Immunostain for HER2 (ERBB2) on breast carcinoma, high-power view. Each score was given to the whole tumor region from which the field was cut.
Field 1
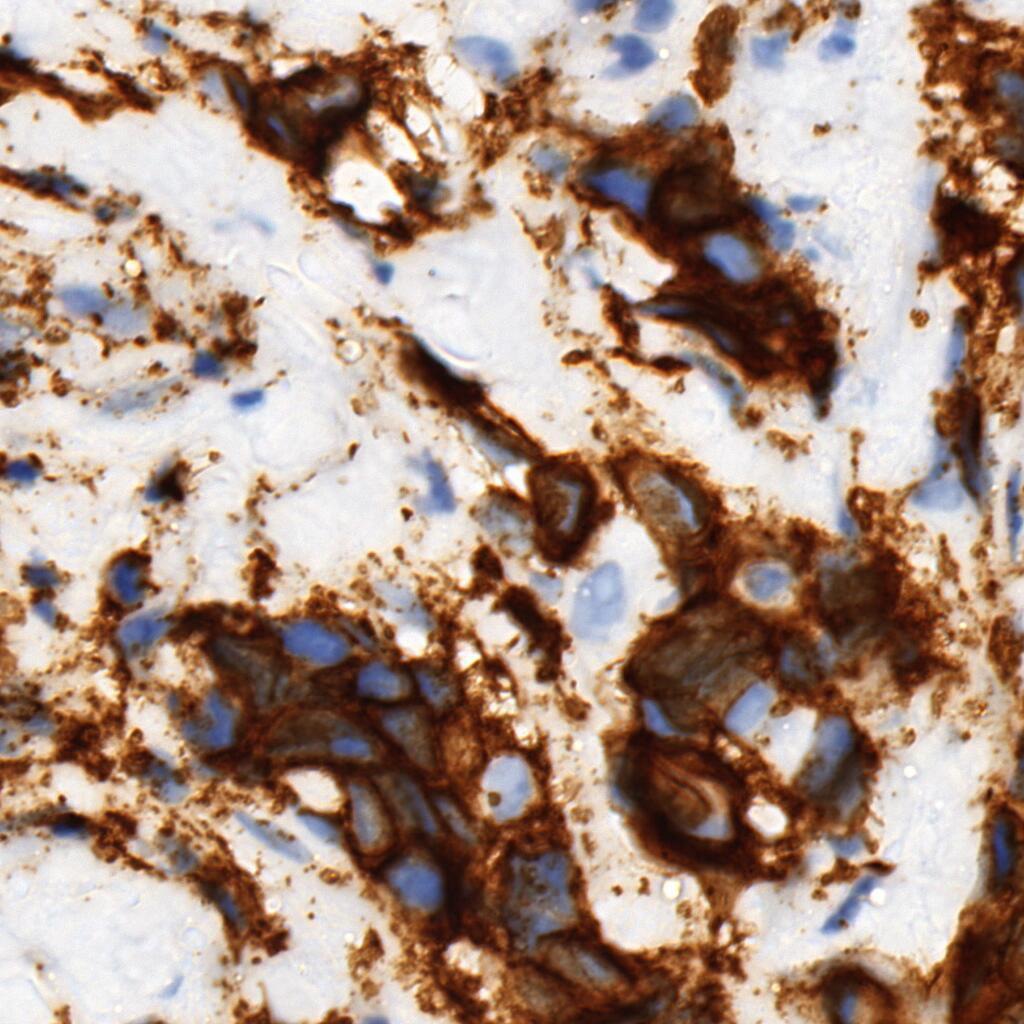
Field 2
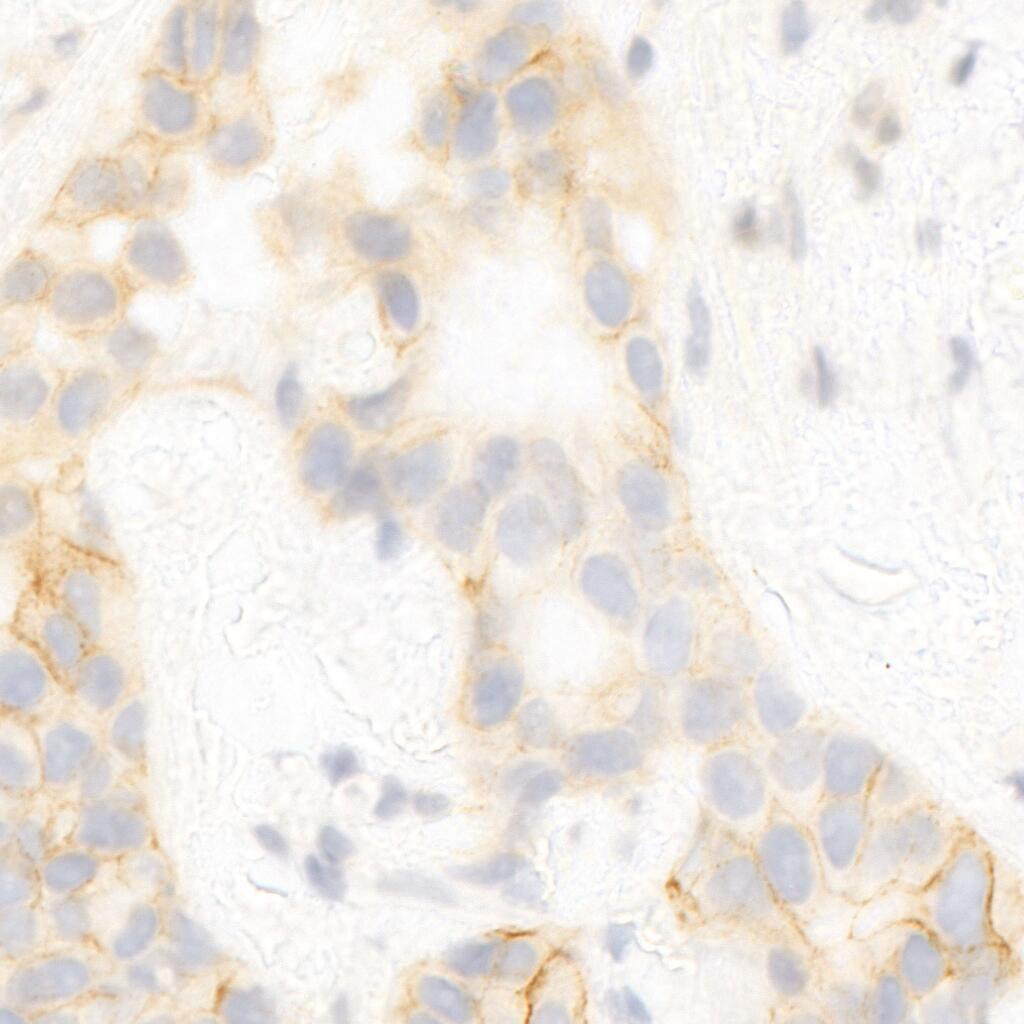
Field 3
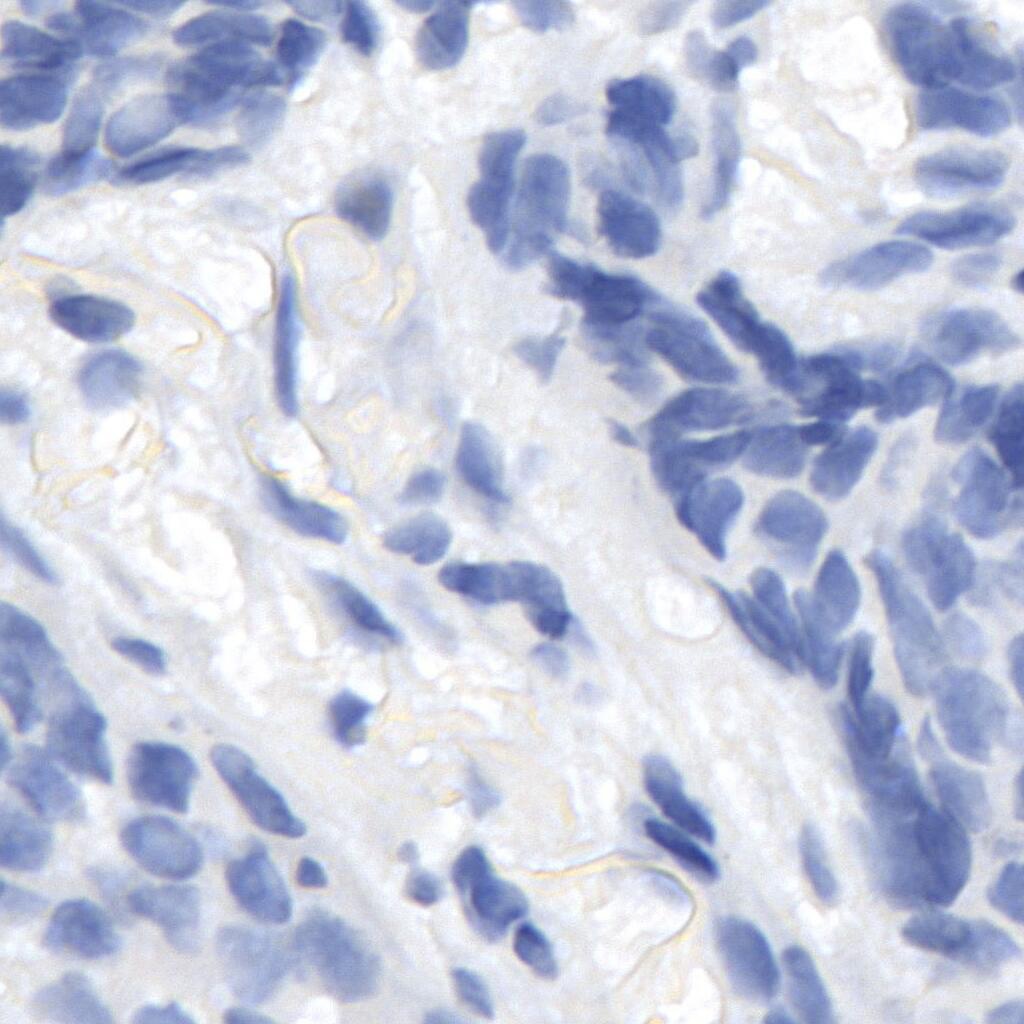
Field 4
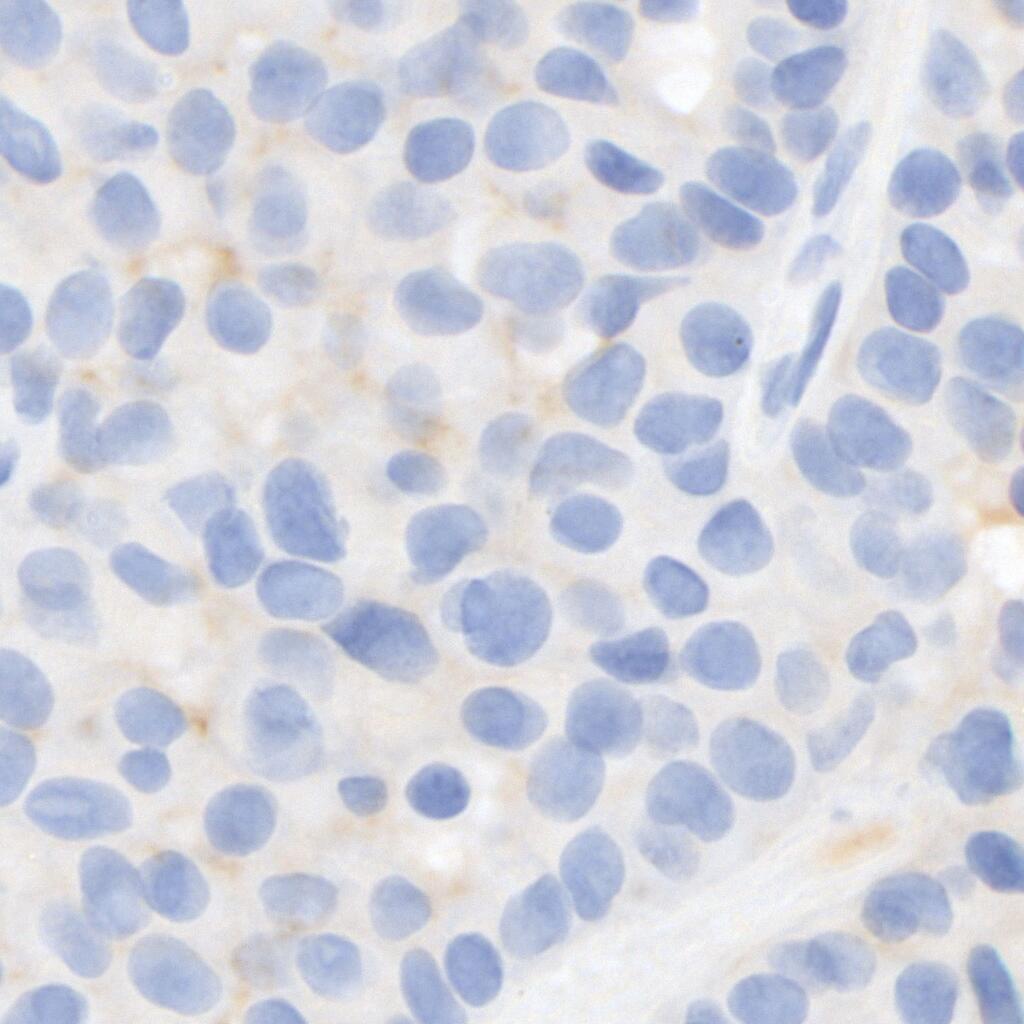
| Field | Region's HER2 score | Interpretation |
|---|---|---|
| 1 | 3+ | positive |
| 2 | 1+ | negative |
| 3 | 0 | negative |
| 4 | 0 | negative |